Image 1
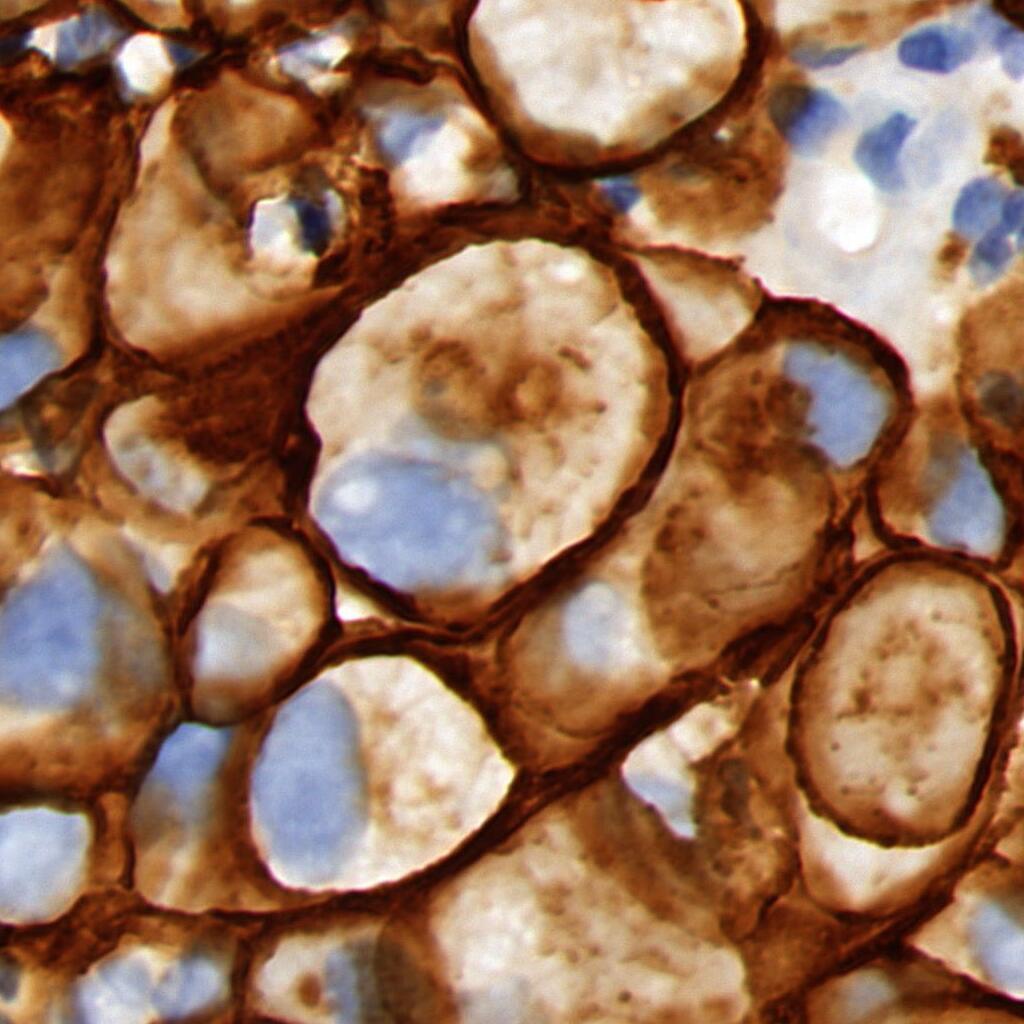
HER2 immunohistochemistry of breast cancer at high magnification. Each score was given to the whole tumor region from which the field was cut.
{"region_her2_ihc_score": "3+", "interpretation": "positive"}
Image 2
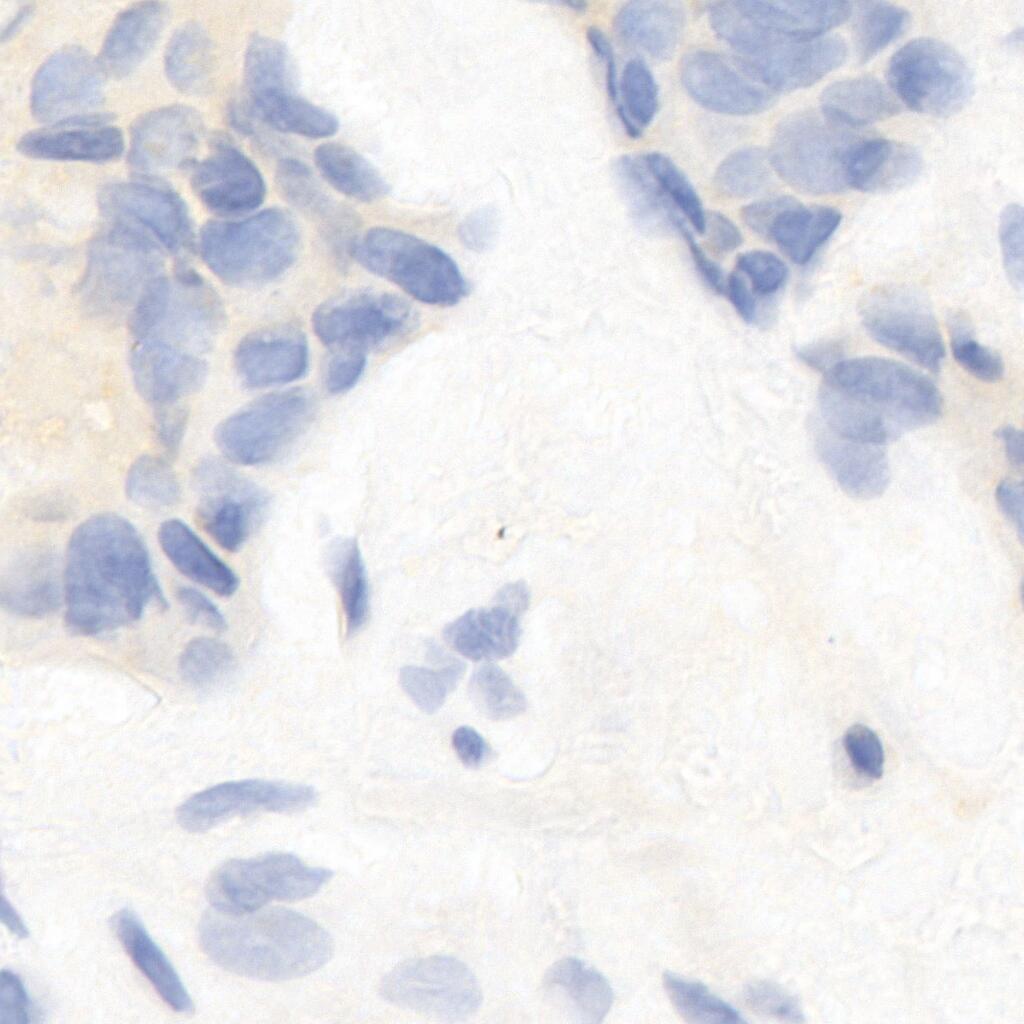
{"region_her2_ihc_score": "0", "interpretation": "negative"}